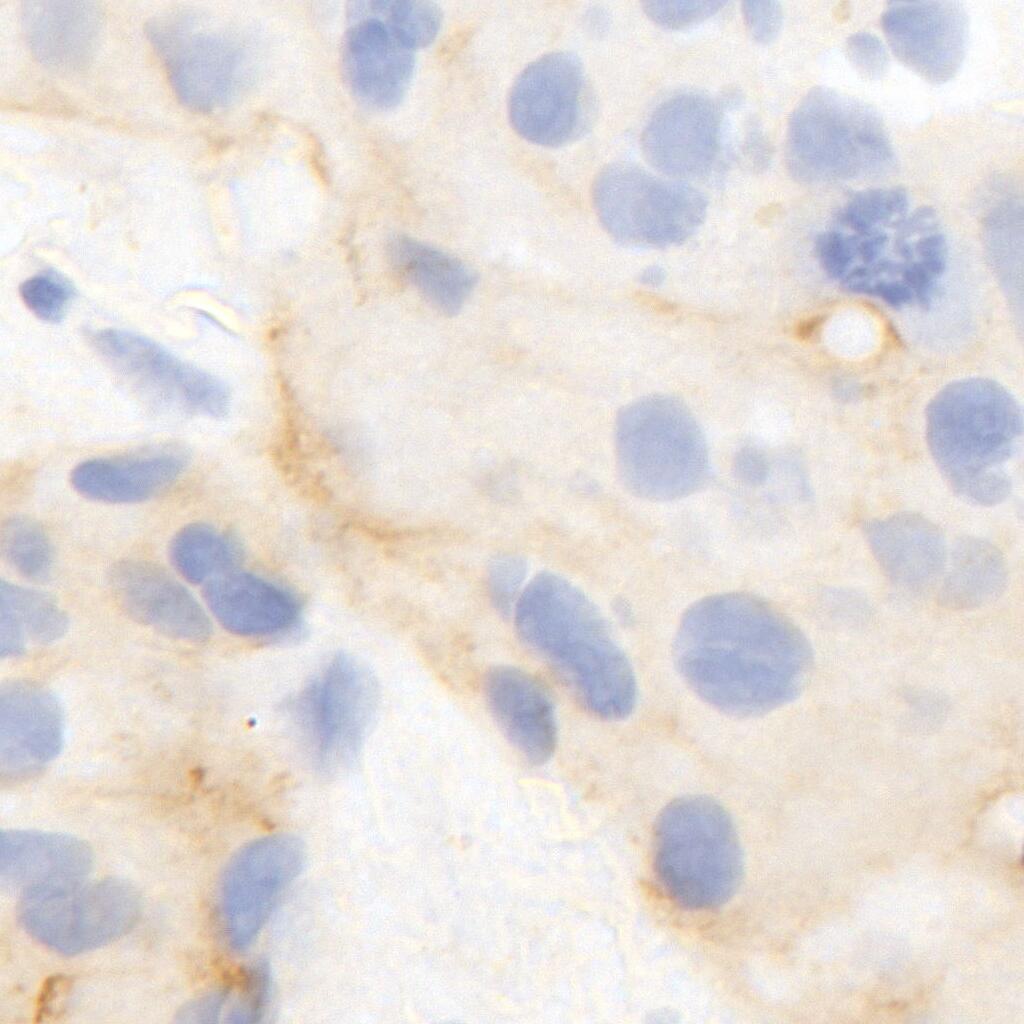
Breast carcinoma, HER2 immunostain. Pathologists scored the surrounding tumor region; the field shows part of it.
IHC score of the tumor region: 1+
Interpretation: negative